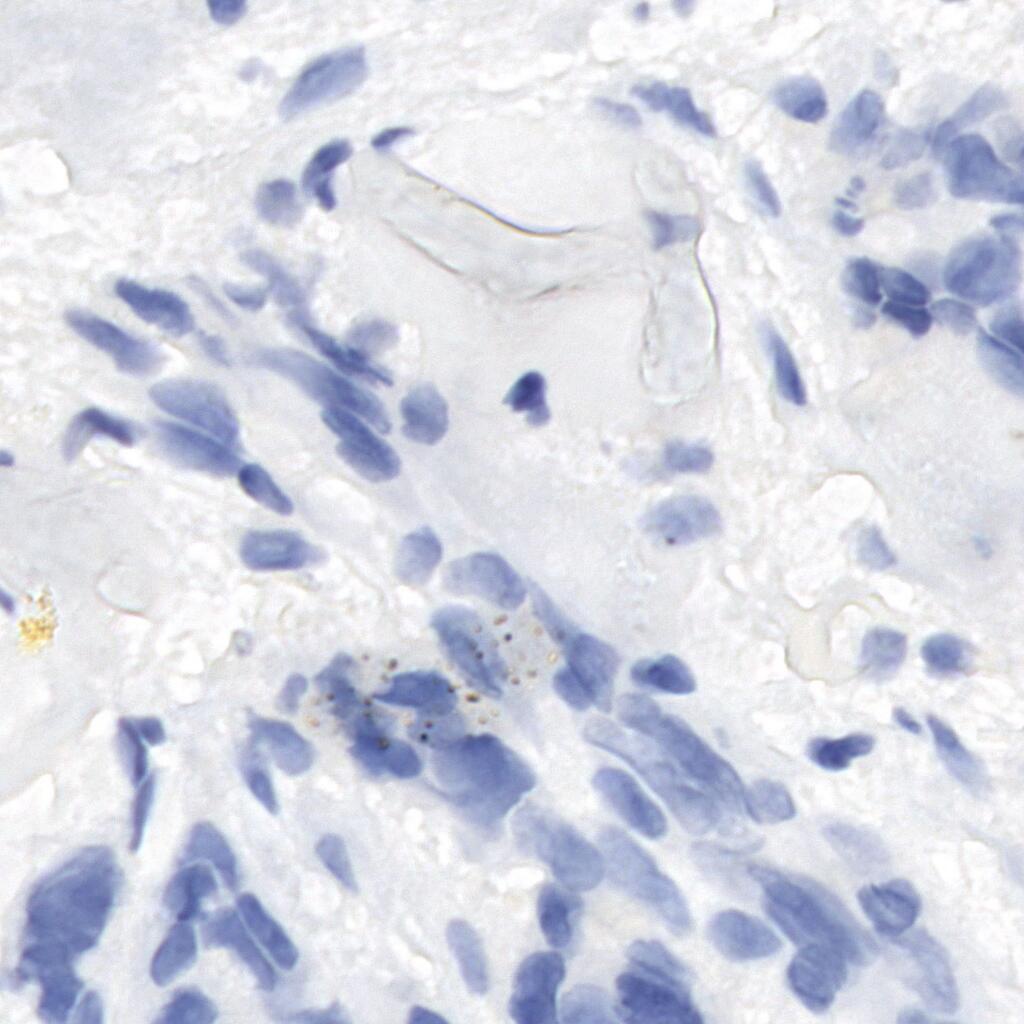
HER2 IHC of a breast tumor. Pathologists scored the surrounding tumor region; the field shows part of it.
{"region_her2_ihc_score": "0", "interpretation": "negative"}